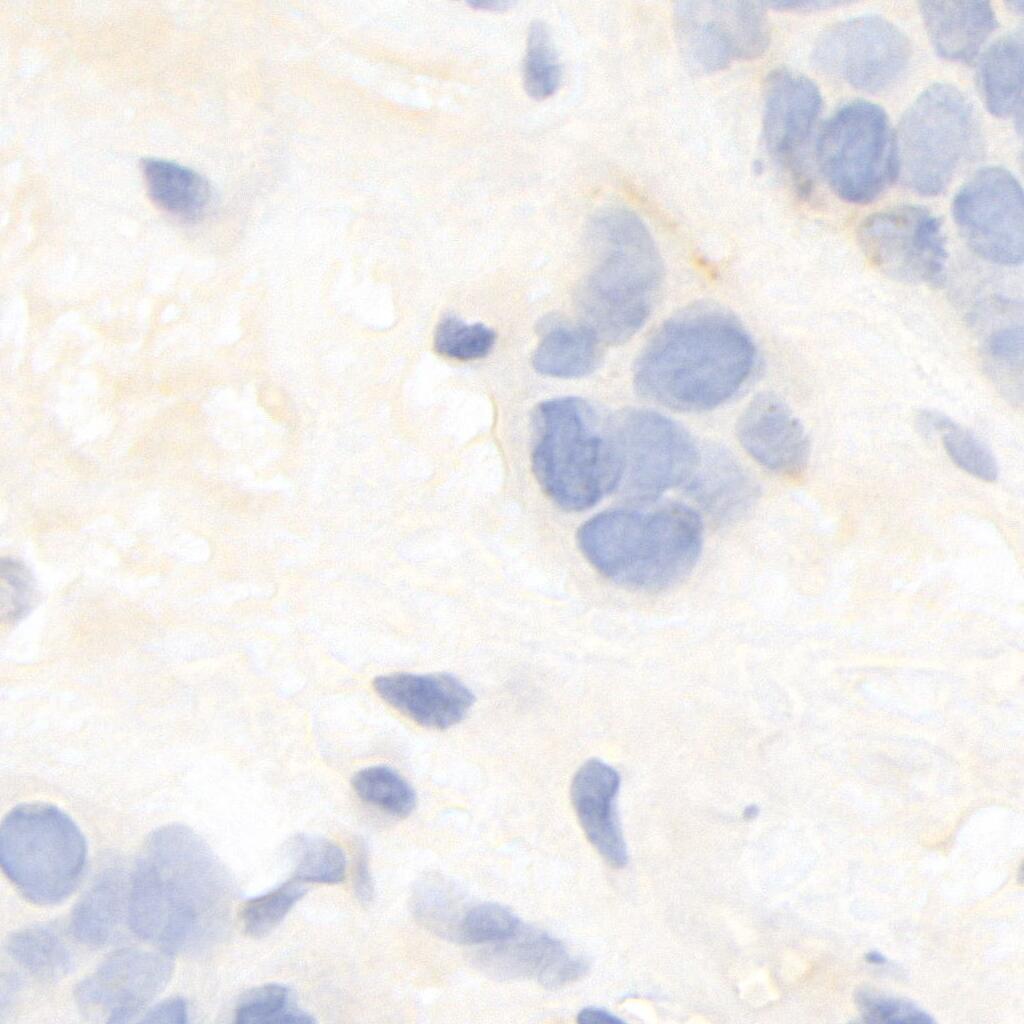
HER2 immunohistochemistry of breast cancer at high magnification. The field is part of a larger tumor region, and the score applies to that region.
IHC score of the tumor region: 0
Interpretation: negative